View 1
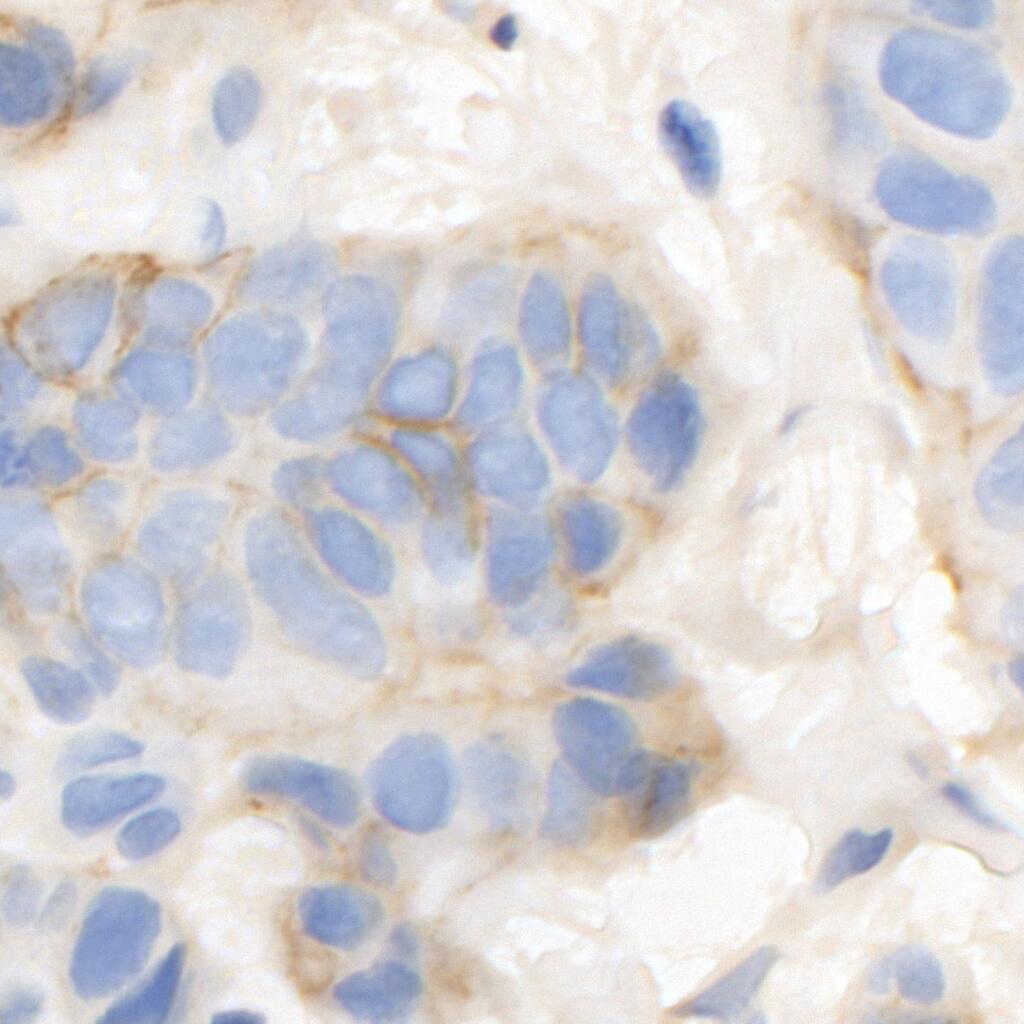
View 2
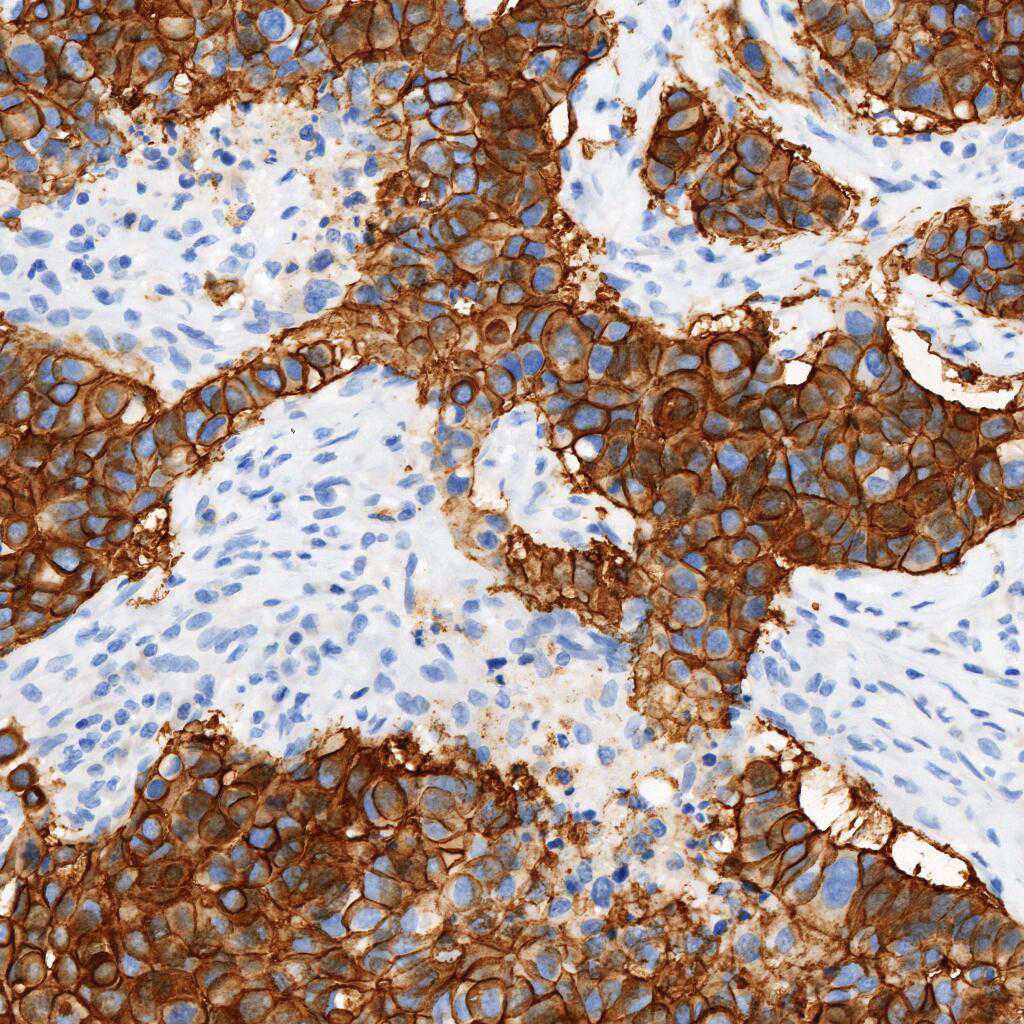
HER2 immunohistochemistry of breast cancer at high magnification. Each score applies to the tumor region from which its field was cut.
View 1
{"region_her2_ihc_score": "1+", "interpretation": "negative"}
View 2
{"region_her2_ihc_score": "3+", "interpretation": "positive"}